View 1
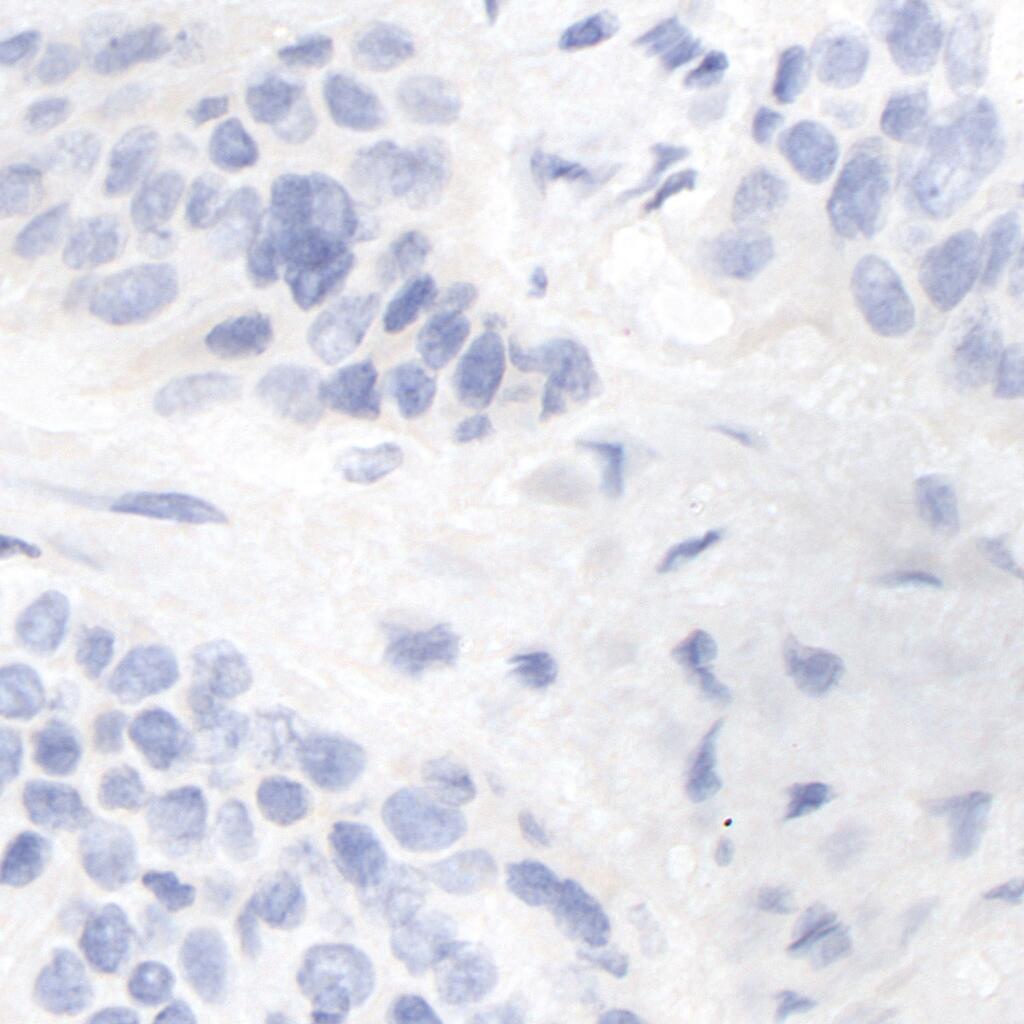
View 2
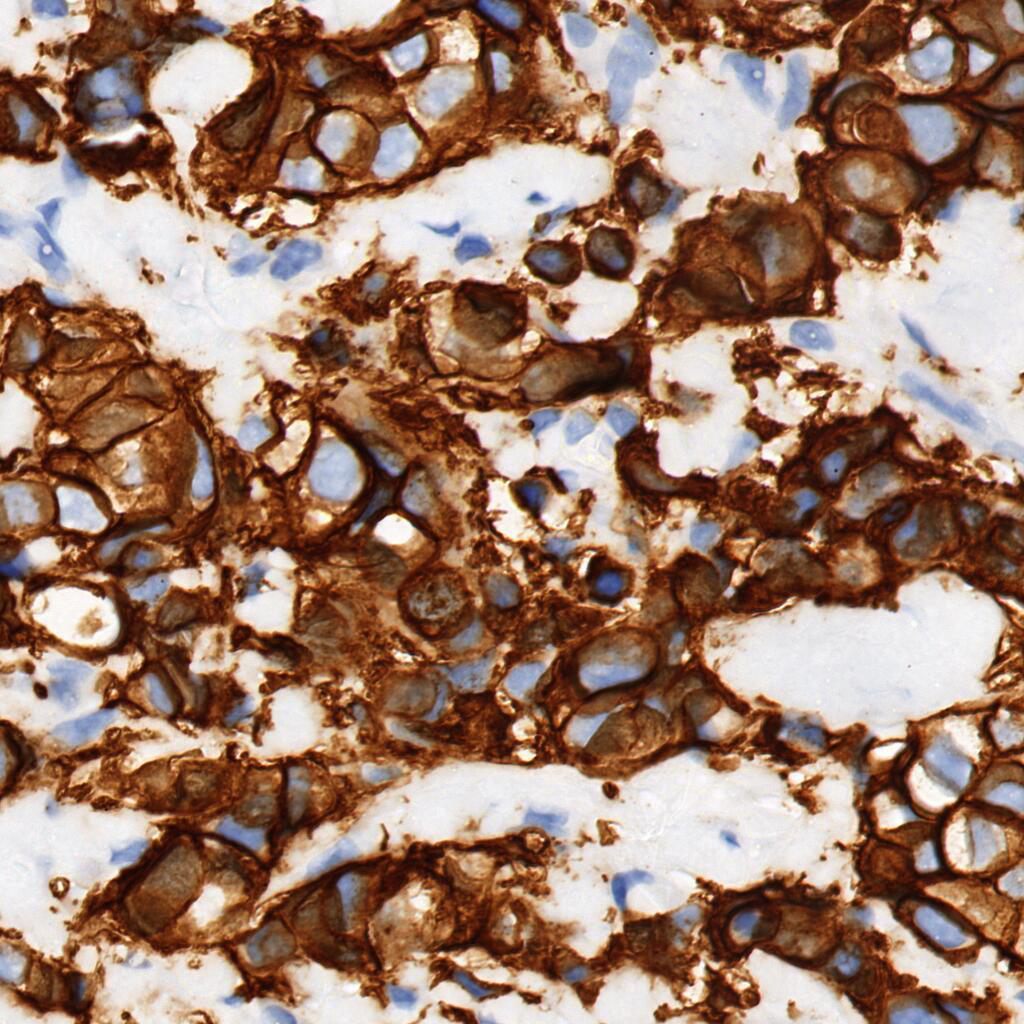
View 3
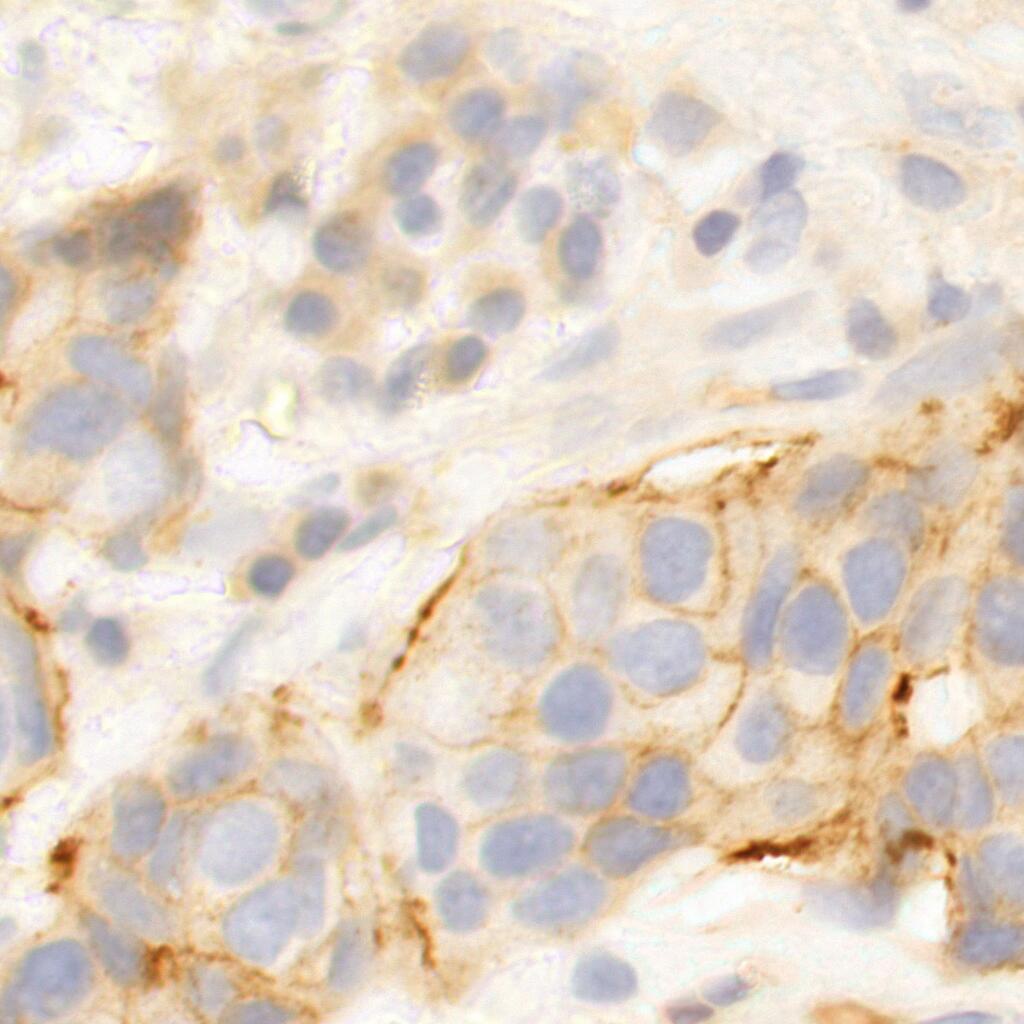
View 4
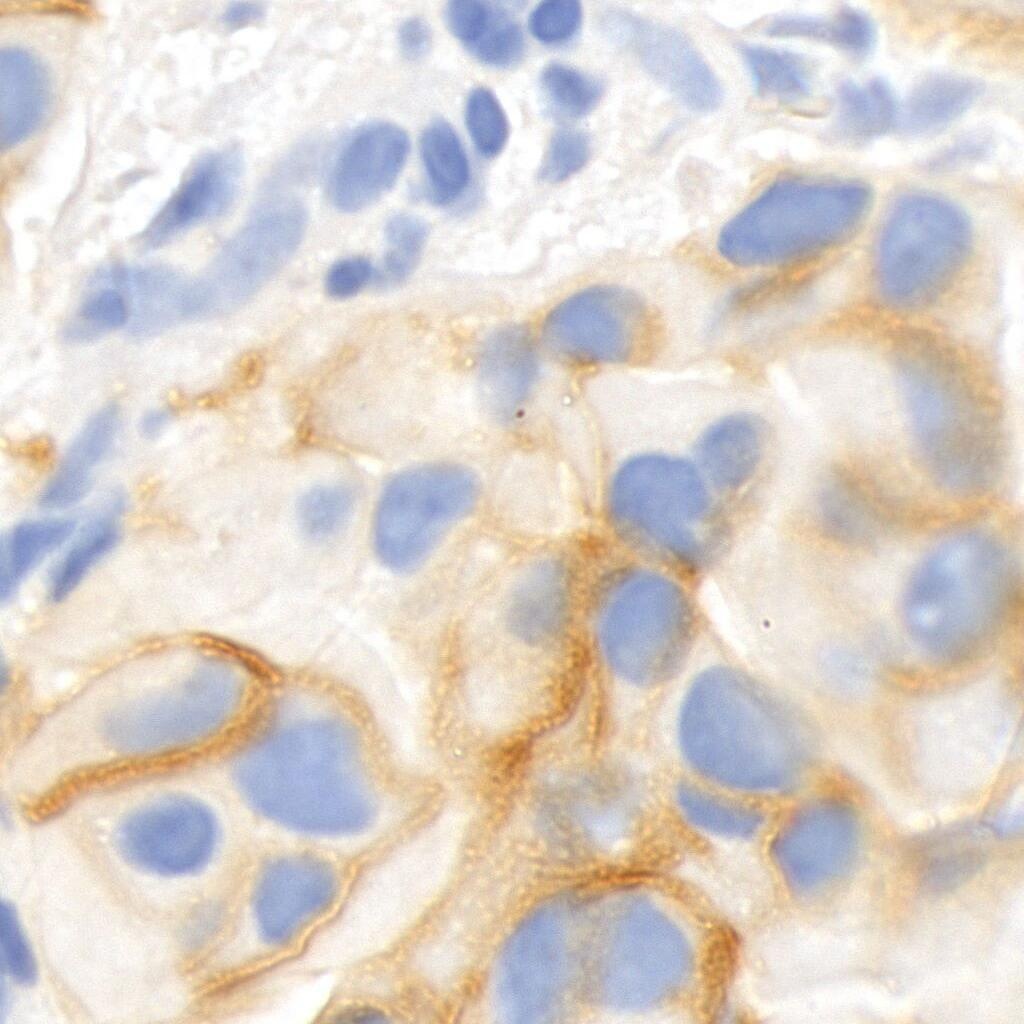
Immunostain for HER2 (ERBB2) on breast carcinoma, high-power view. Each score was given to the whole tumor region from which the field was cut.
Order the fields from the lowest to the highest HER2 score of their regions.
View 1 (0), View 3 (1+), View 4 (2+), View 2 (3+).
View 1: negative.
View 2: positive.
View 3: negative.
View 4: equivocal.